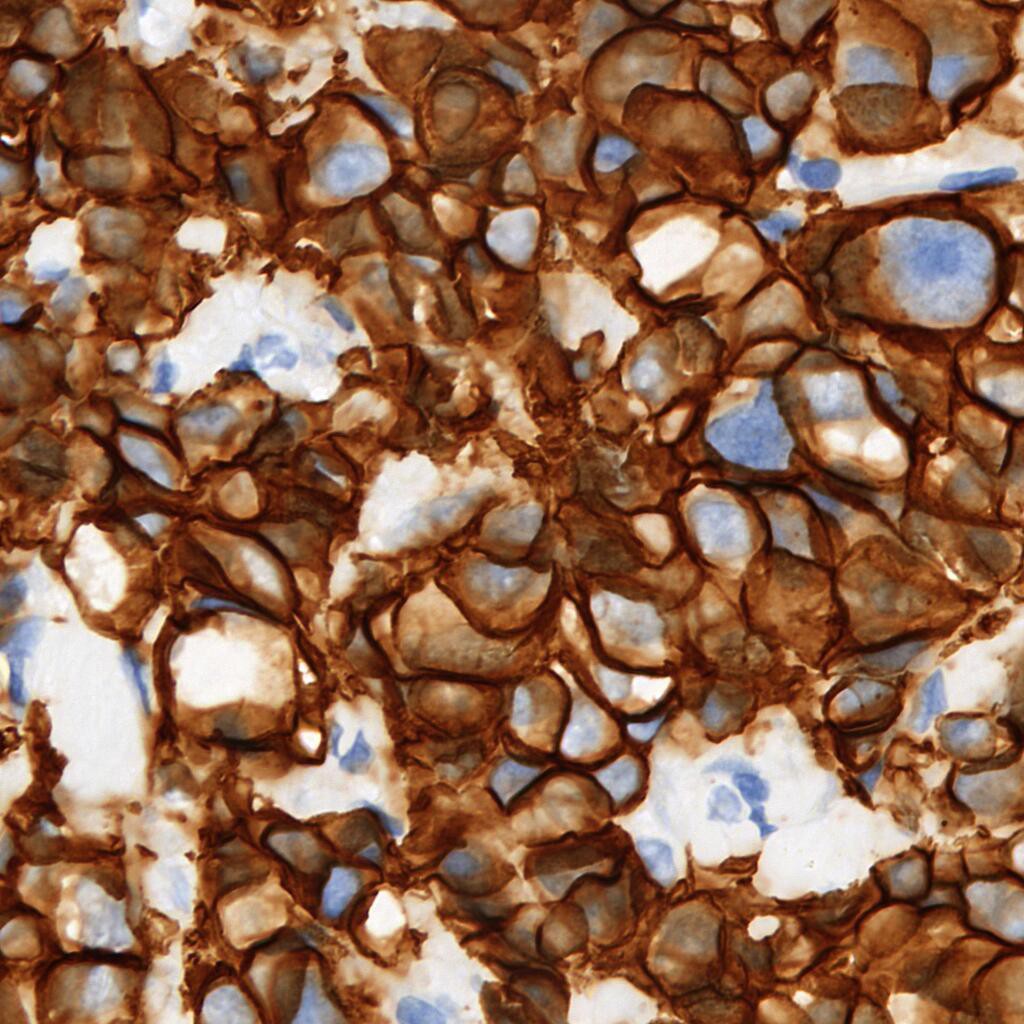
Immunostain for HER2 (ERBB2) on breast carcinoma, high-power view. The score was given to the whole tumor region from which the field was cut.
HER2 score of the region: 3+, positive. This score means intense, complete circumferential membrane staining in over 10% of tumor cells. One field does not decide a patient's score, which is read over all tumor cells in the specimen.